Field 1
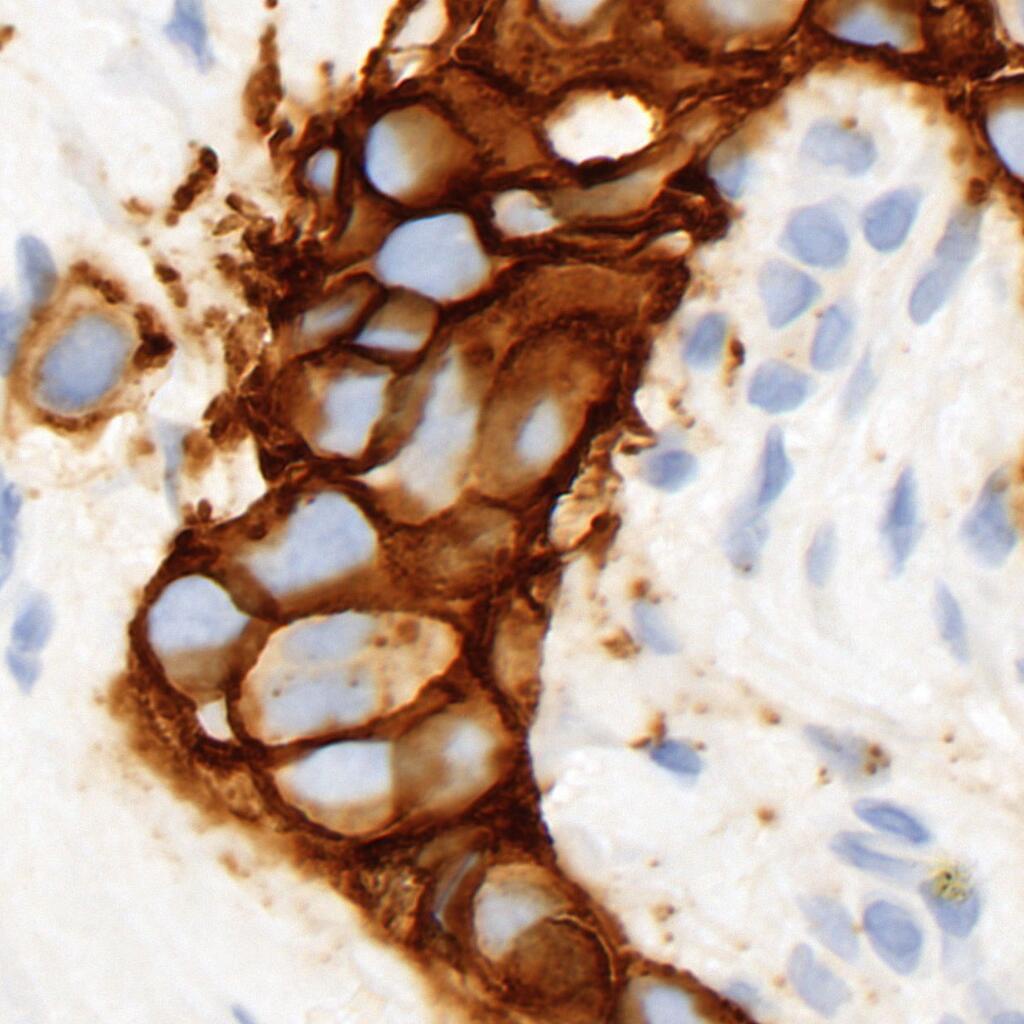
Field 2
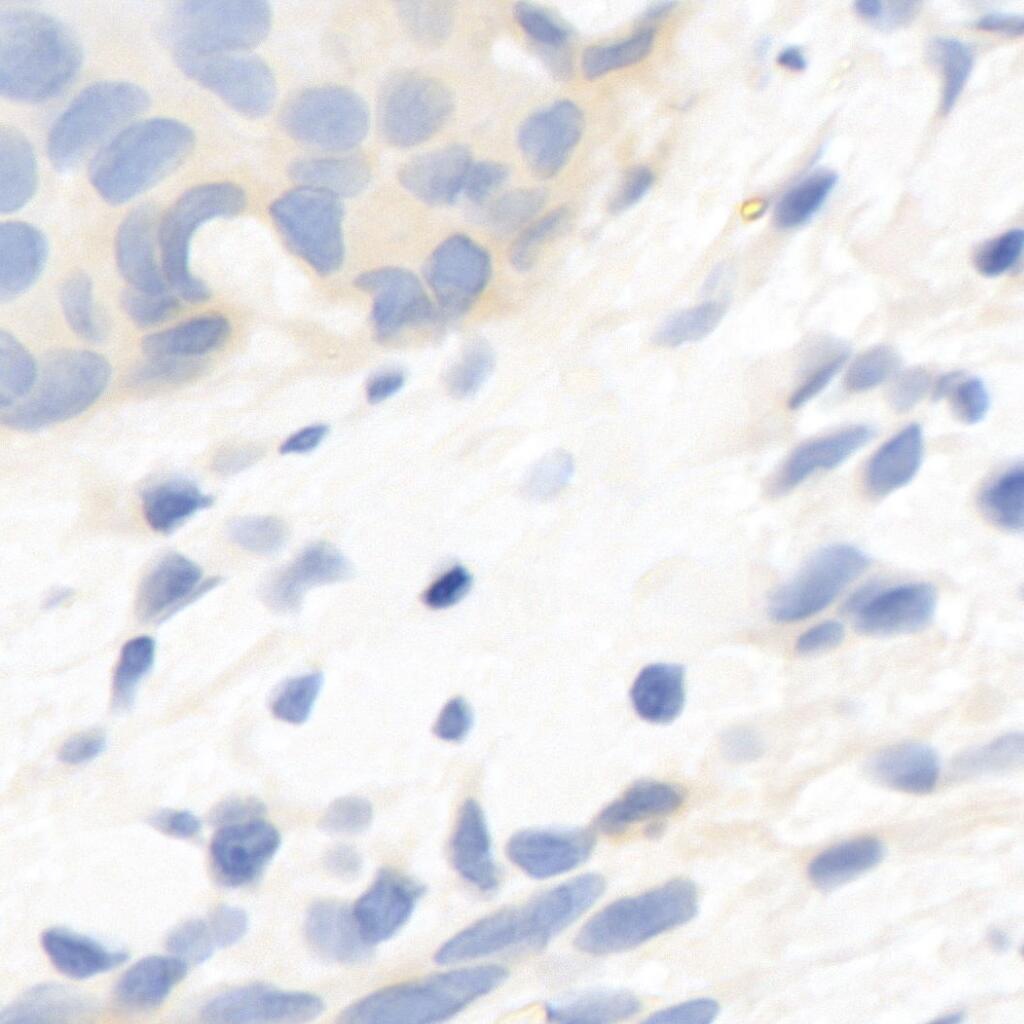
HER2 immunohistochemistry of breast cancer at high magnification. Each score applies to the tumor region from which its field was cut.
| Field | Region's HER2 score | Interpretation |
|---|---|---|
| 1 | 3+ | positive |
| 2 | 0 | negative |